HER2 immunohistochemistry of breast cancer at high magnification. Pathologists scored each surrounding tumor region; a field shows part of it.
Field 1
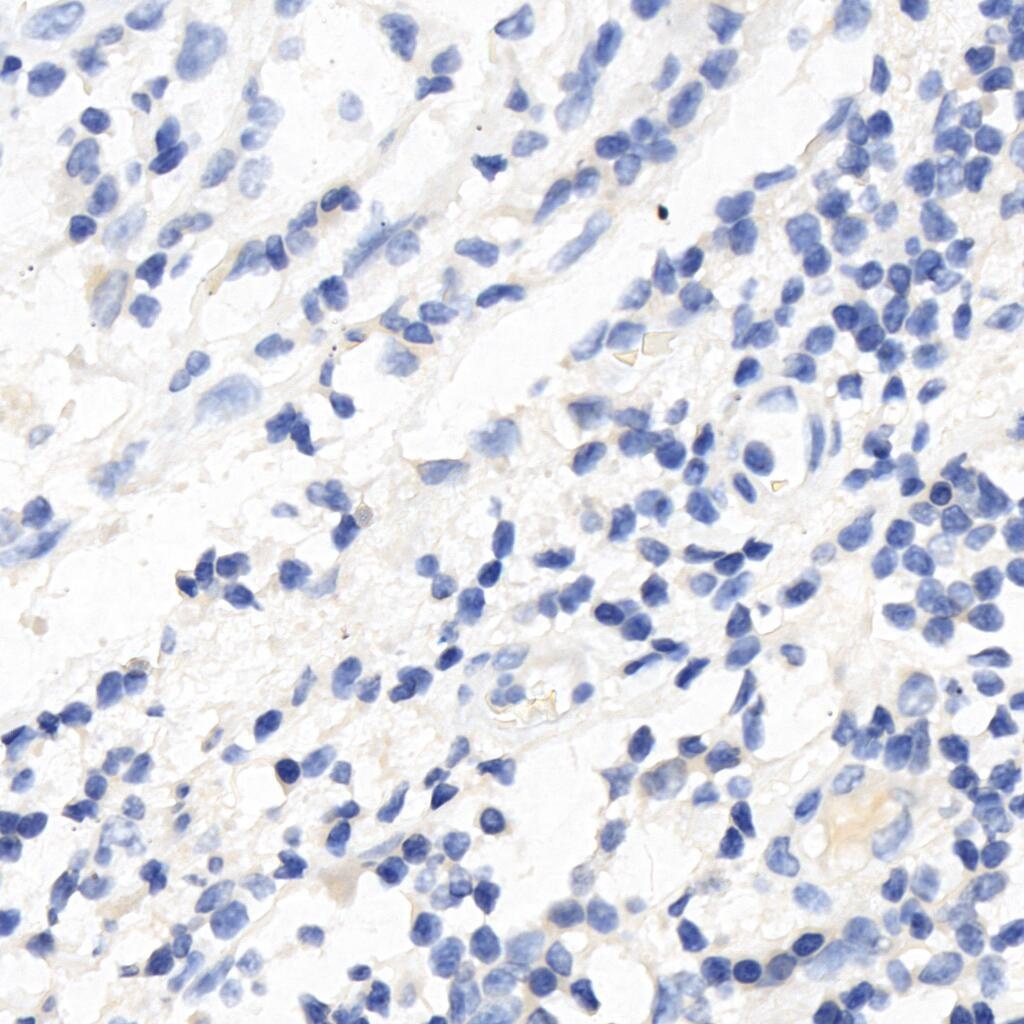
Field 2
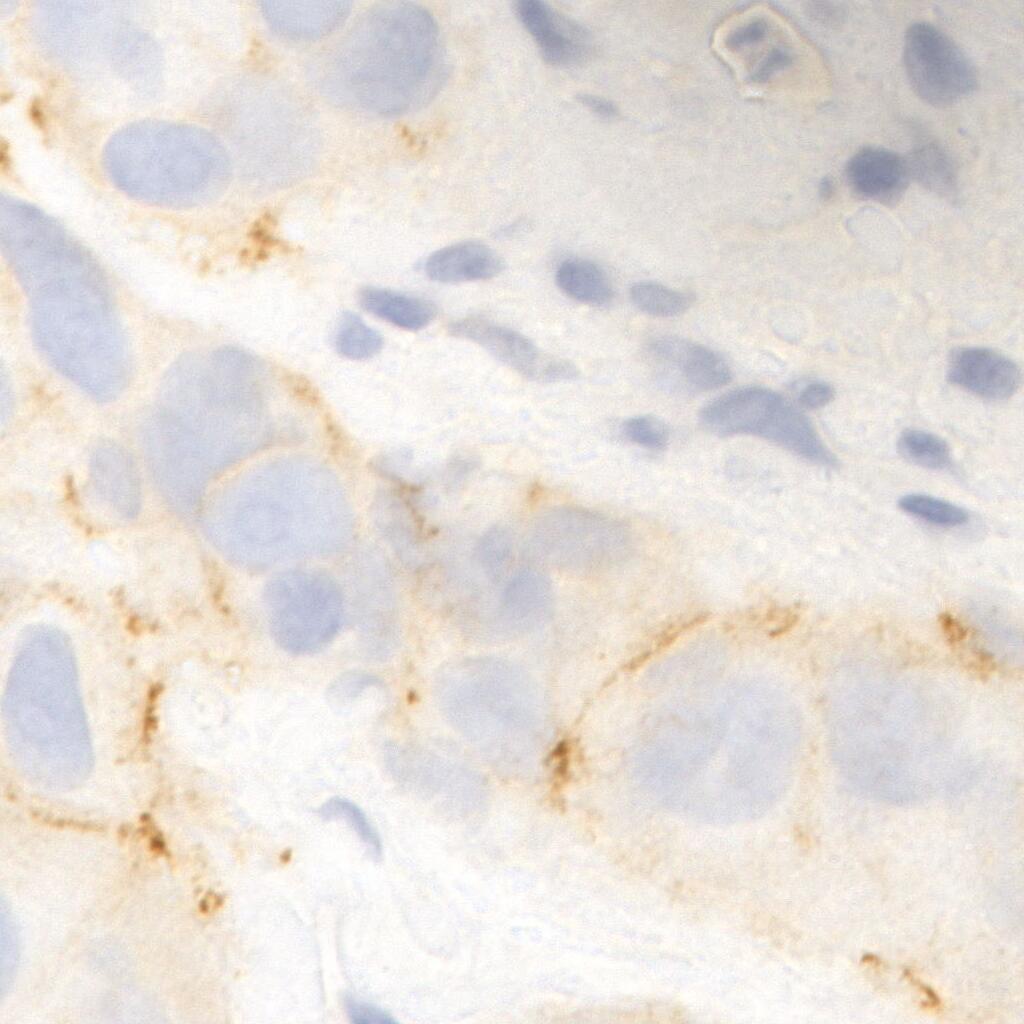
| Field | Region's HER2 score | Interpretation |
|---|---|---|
| 1 | 0 | negative |
| 2 | 1+ | negative |